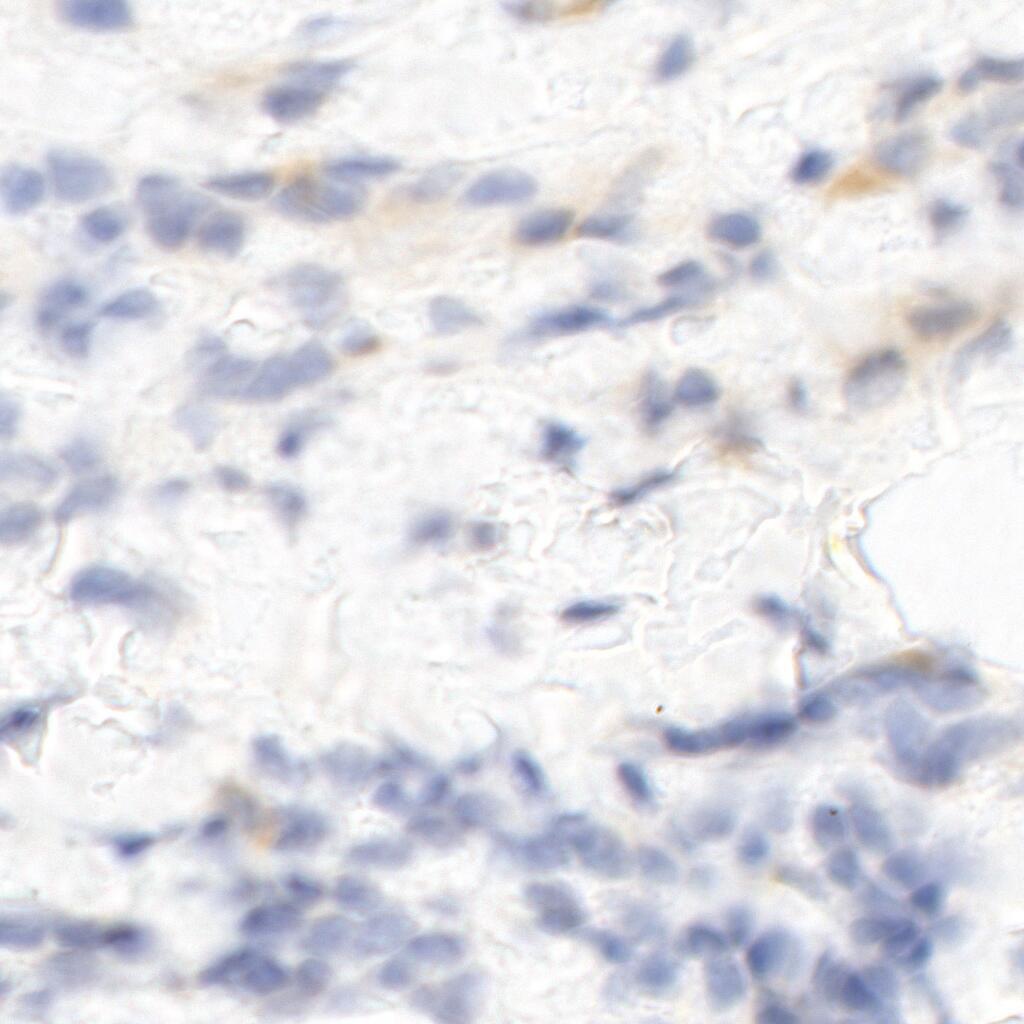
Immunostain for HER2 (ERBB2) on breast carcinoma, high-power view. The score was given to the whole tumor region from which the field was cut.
HER2 score of the region: 0
Interpretation: negative